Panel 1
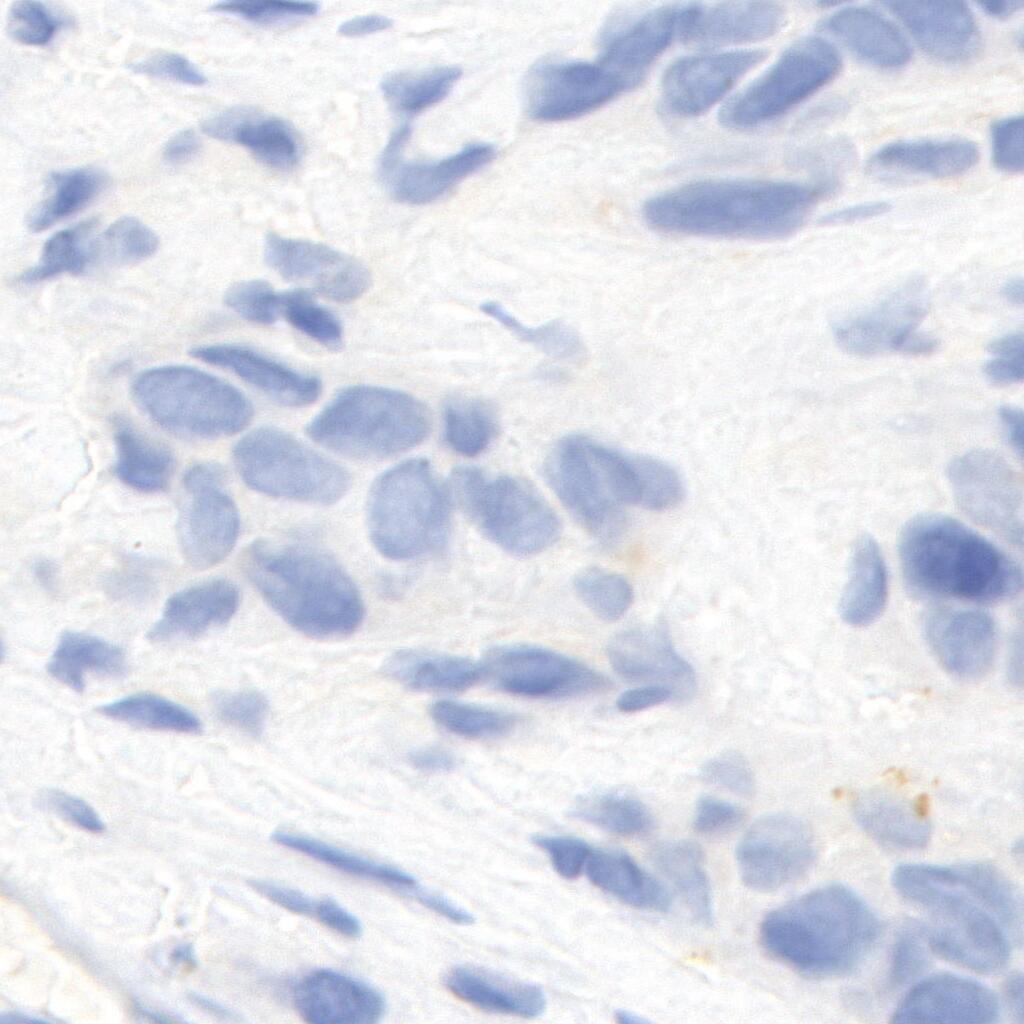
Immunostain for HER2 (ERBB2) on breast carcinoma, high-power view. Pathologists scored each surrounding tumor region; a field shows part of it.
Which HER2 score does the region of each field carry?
HER2 score of the region: 0 (negative).
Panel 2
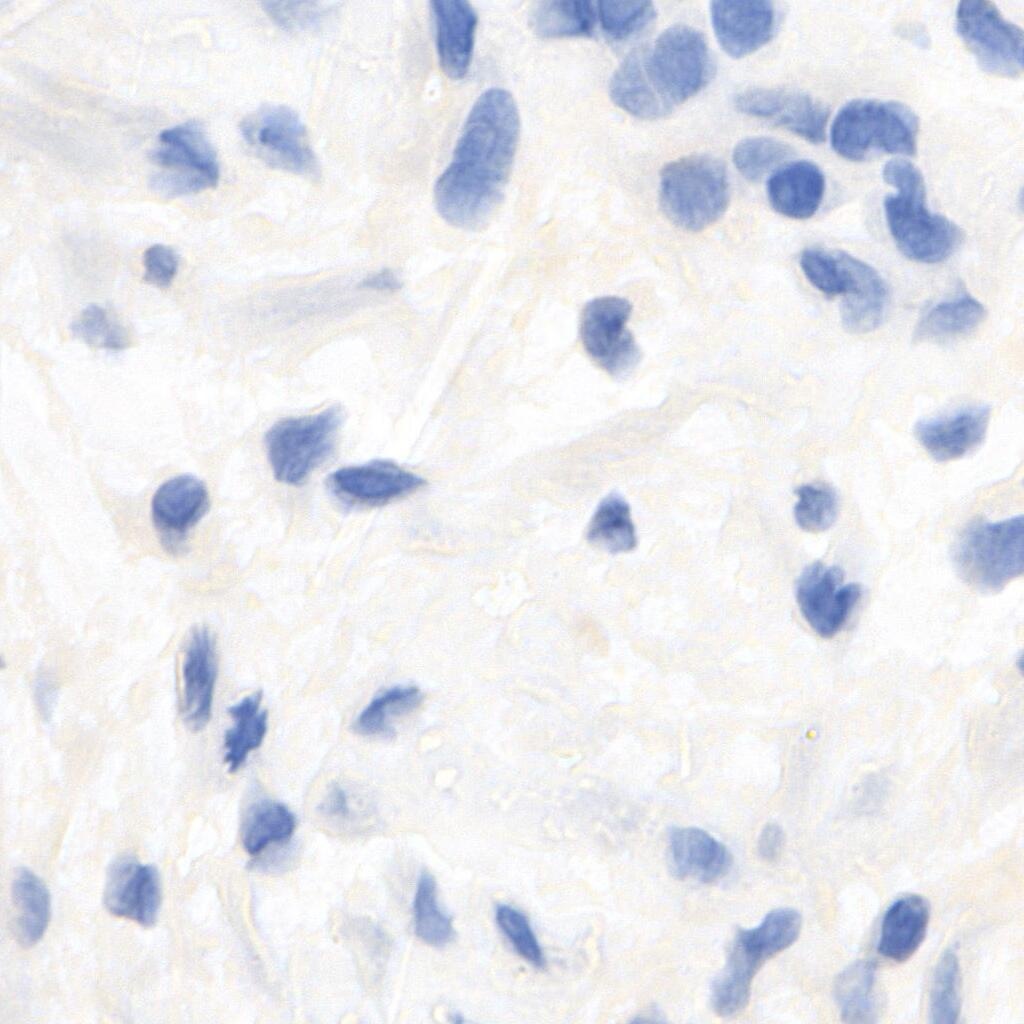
The region is negative for HER2 by immunohistochemistry (score 0).
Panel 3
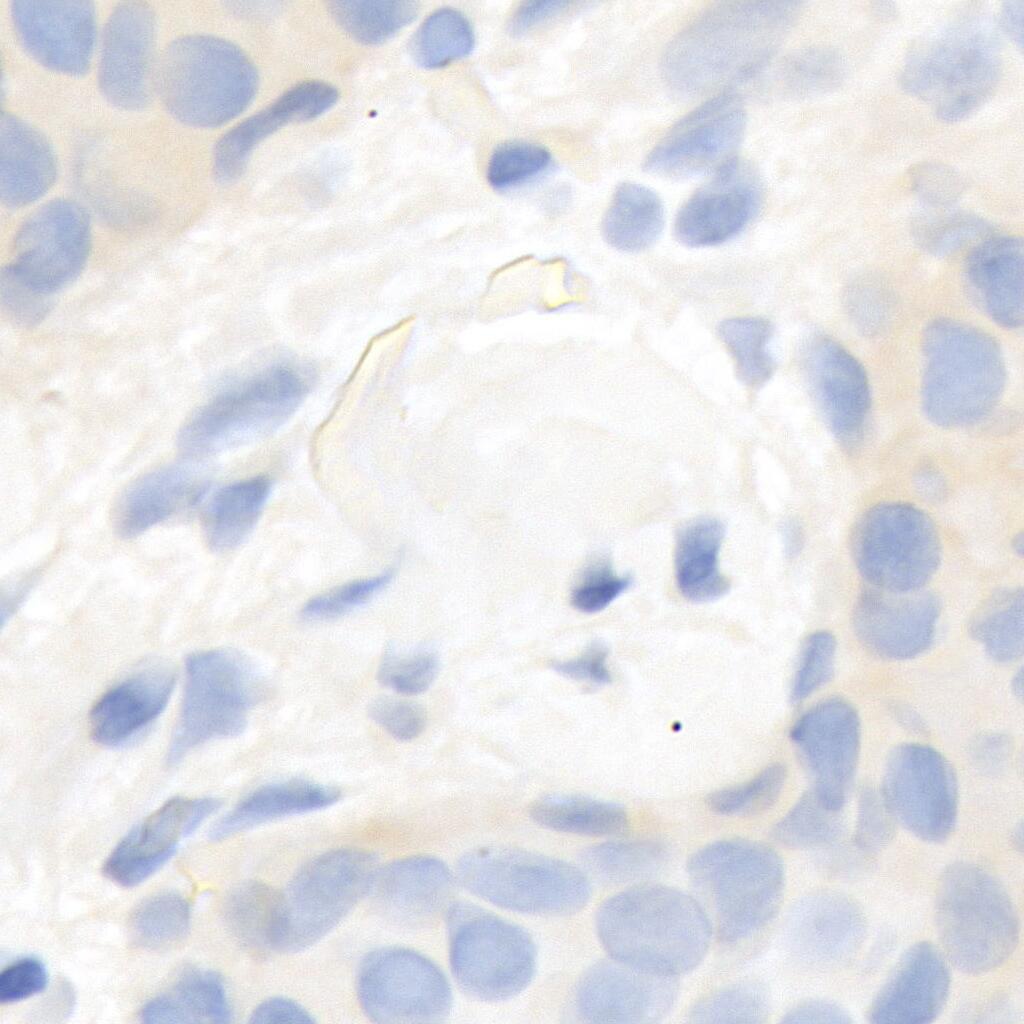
HER2 score of the region: 0 (negative).
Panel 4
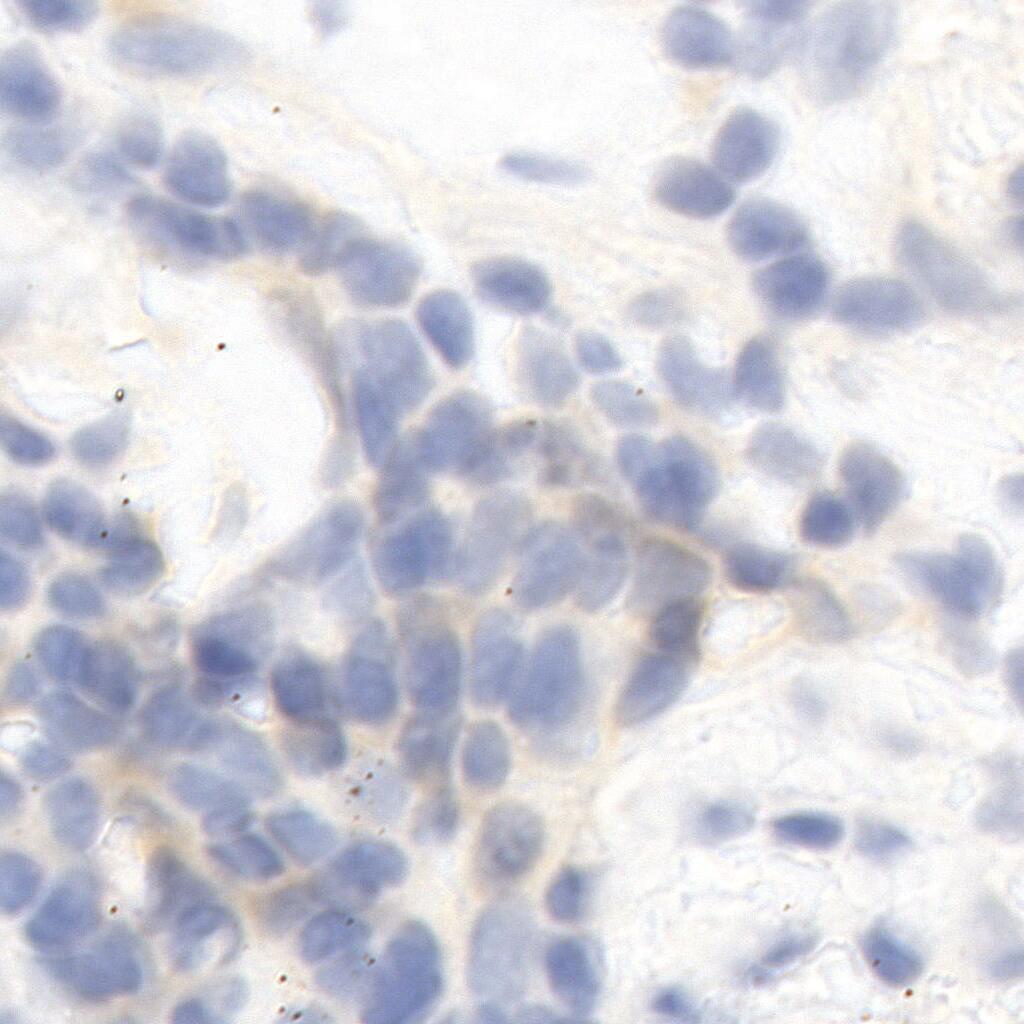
HER2 score of the region: 0 (negative).